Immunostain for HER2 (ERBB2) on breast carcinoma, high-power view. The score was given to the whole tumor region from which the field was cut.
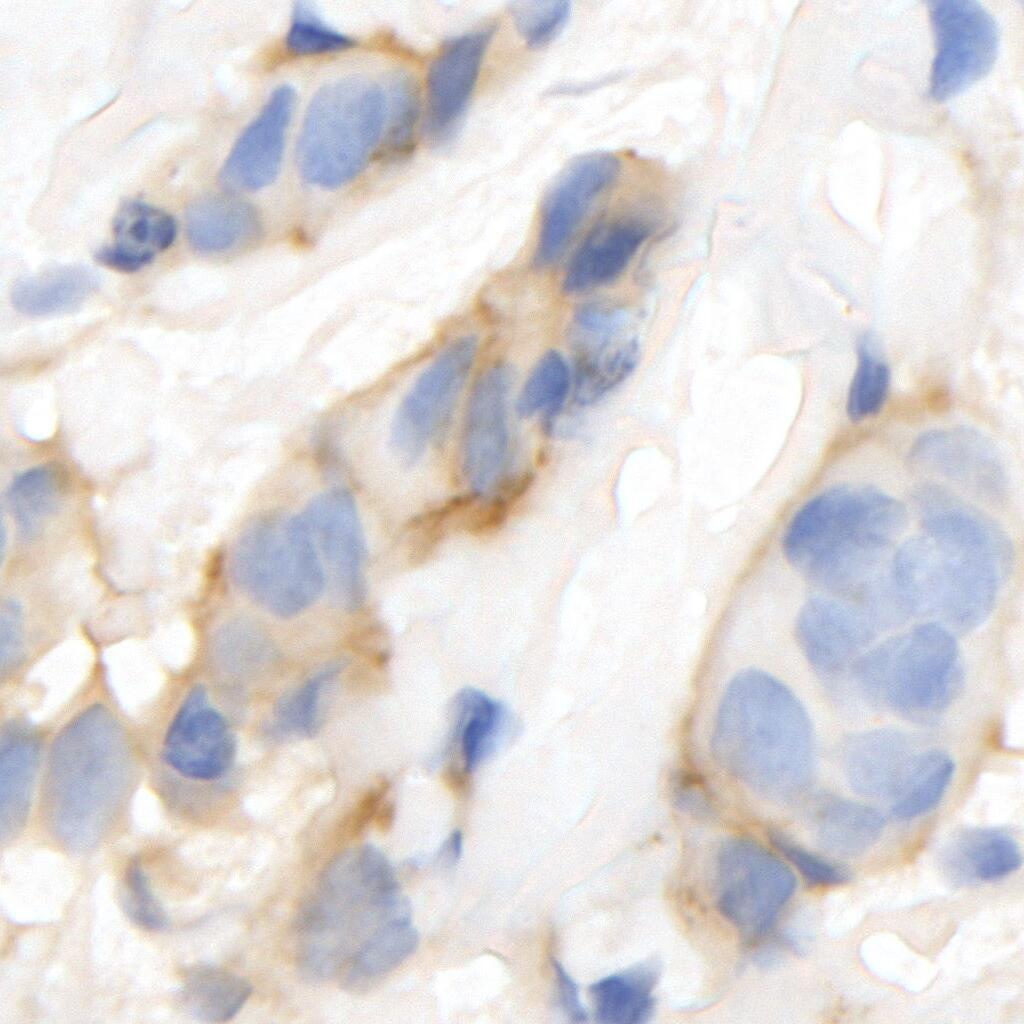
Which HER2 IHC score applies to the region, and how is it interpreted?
HER2 score of the region: 1+, negative. This score means faint or weak, incomplete membrane staining. One field does not decide a patient's score, which is read over all tumor cells in the specimen.